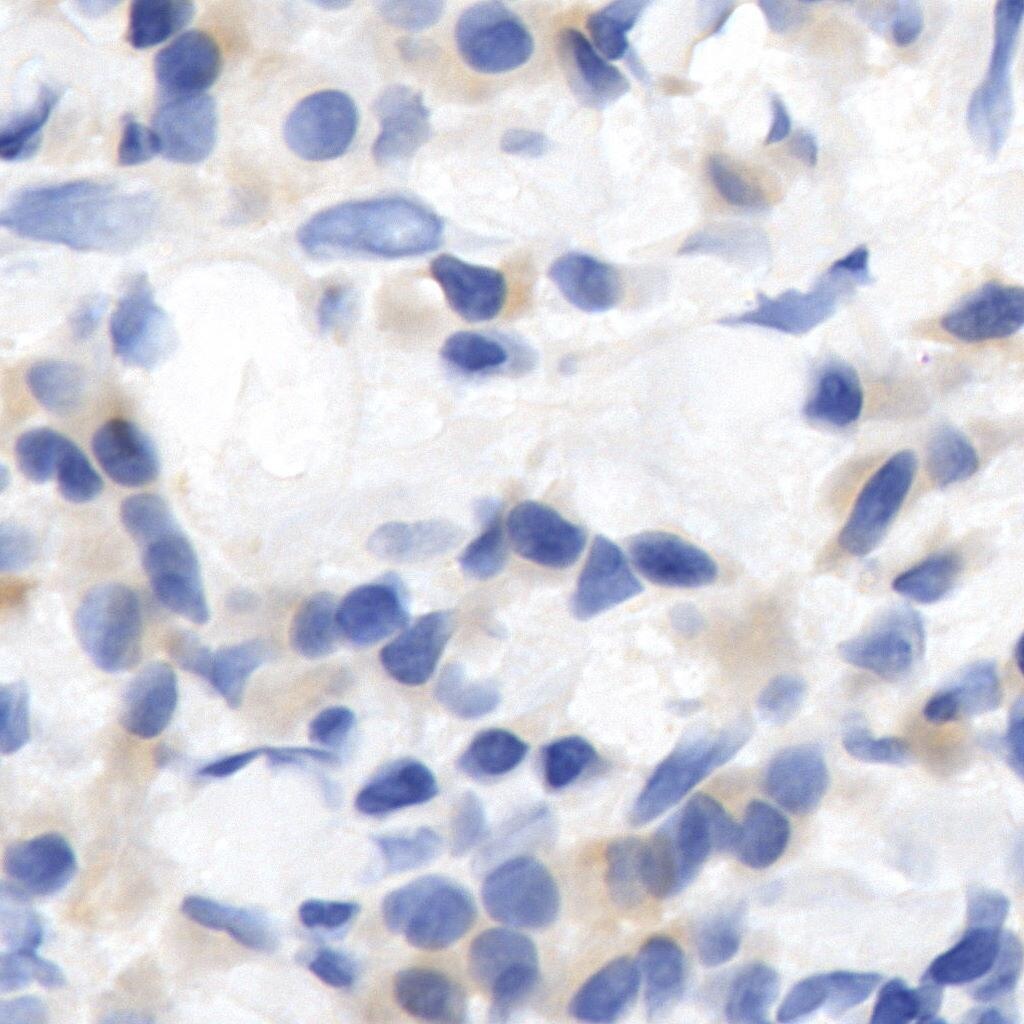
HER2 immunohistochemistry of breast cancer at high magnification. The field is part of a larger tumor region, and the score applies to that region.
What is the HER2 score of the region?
IHC score of the tumor region: 0 (negative).